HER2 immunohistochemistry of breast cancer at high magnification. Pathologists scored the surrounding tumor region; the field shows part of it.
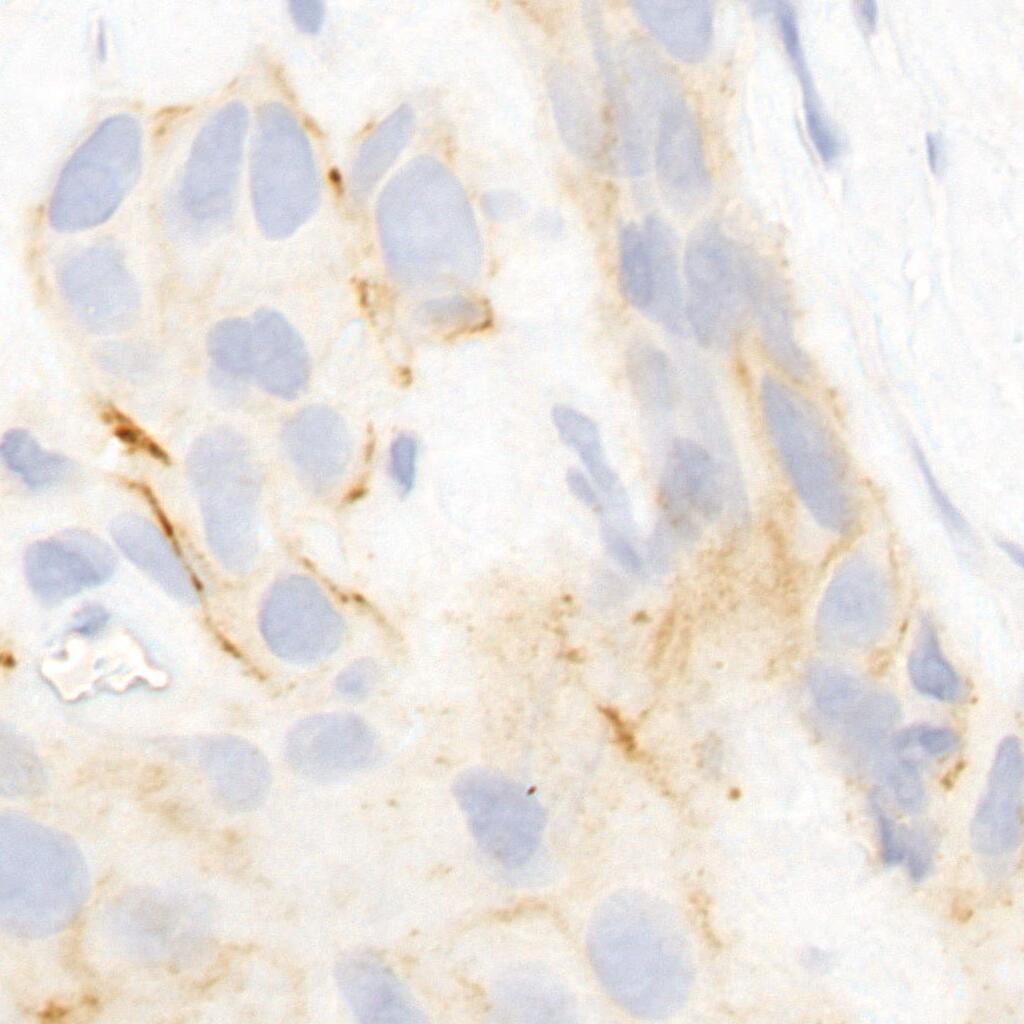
IHC score of the tumor region: 1+
Interpretation: negative